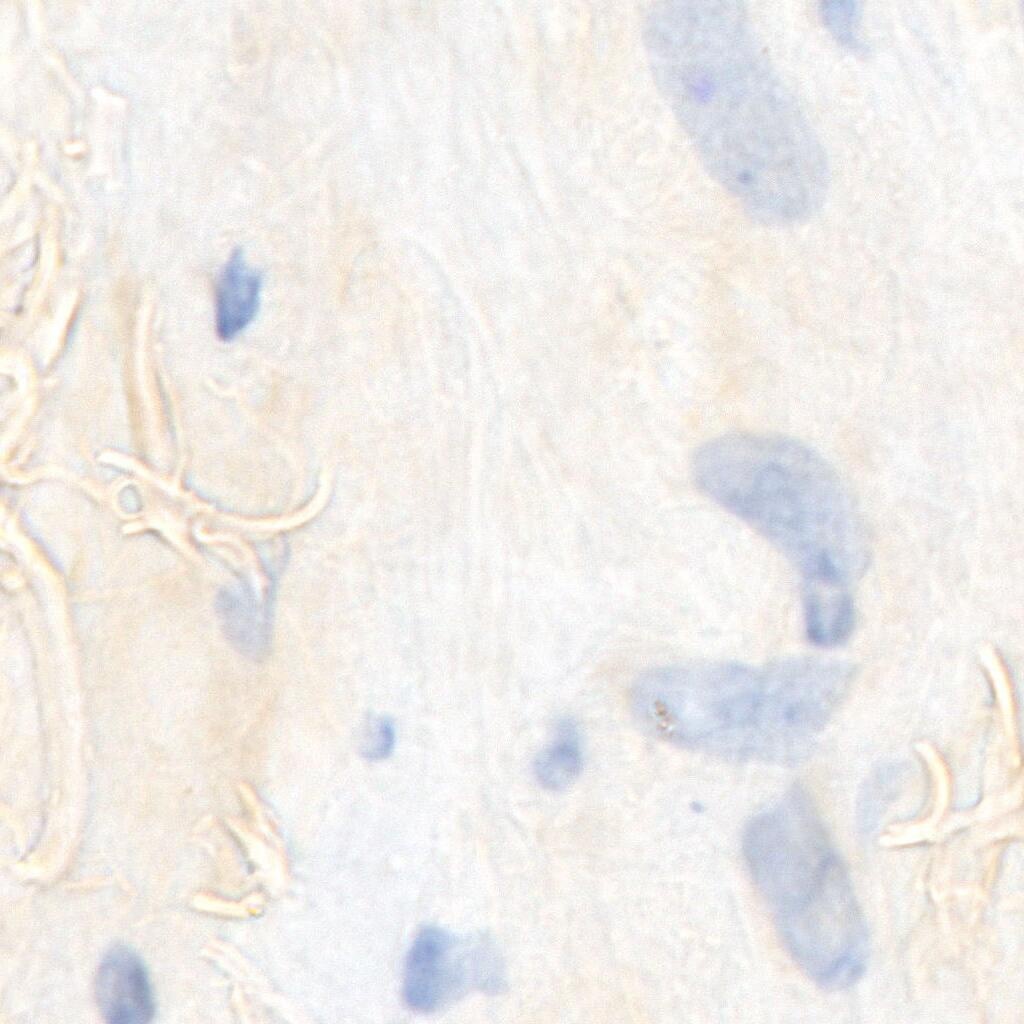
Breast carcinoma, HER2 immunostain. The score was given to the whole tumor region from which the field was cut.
HER2 score of the region: 0
Interpretation: negative